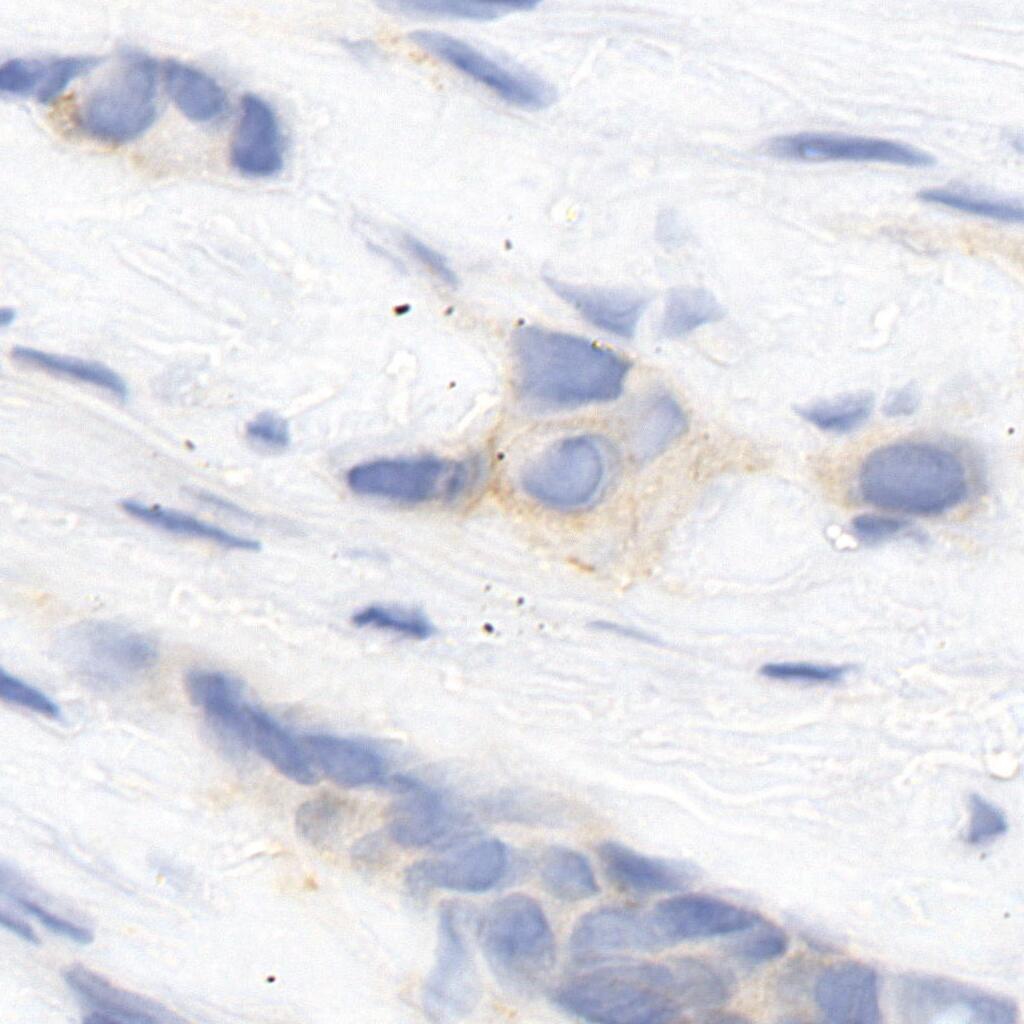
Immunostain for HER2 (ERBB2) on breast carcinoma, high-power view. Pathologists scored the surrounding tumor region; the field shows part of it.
The region scores 1+, a score defined as faint or weak, incomplete membrane staining. The result is negative.